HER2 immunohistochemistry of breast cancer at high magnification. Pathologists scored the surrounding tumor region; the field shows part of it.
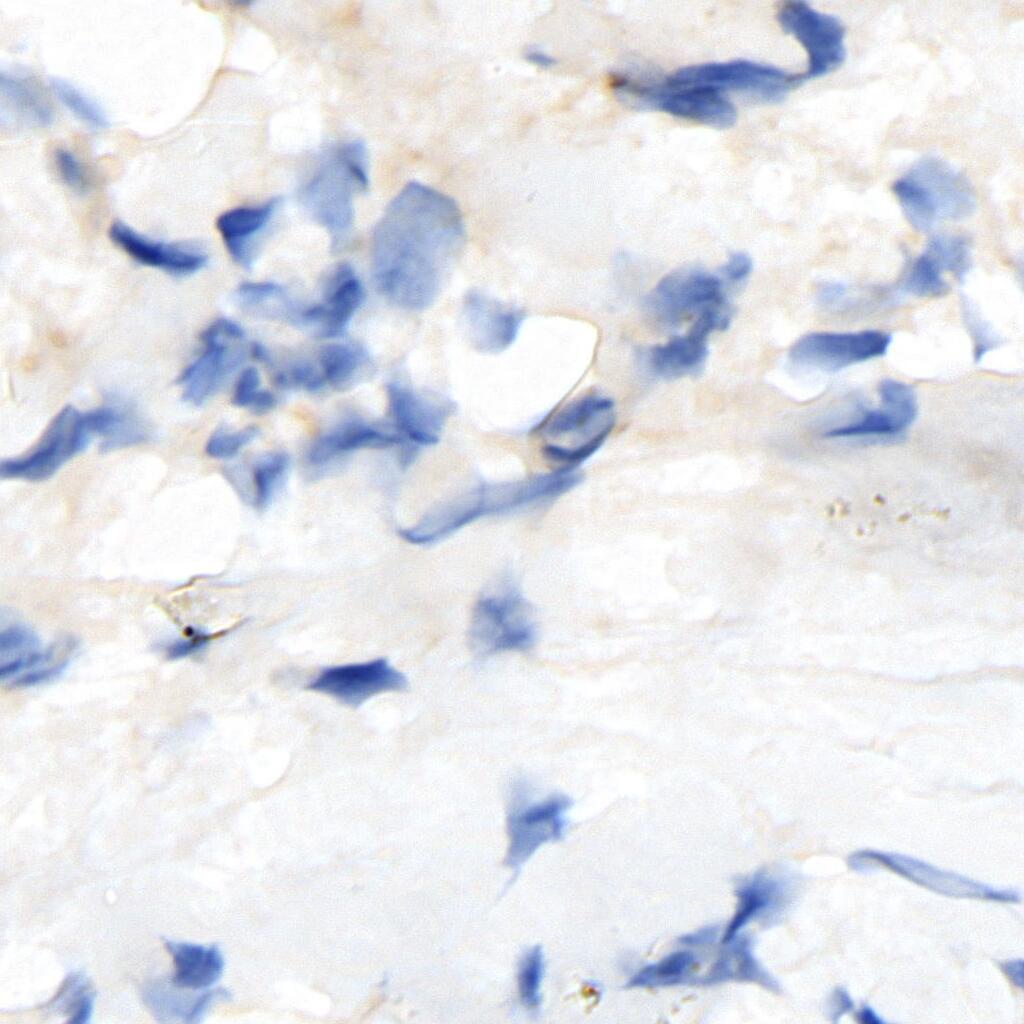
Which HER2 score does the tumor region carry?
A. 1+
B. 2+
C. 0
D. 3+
C. 0